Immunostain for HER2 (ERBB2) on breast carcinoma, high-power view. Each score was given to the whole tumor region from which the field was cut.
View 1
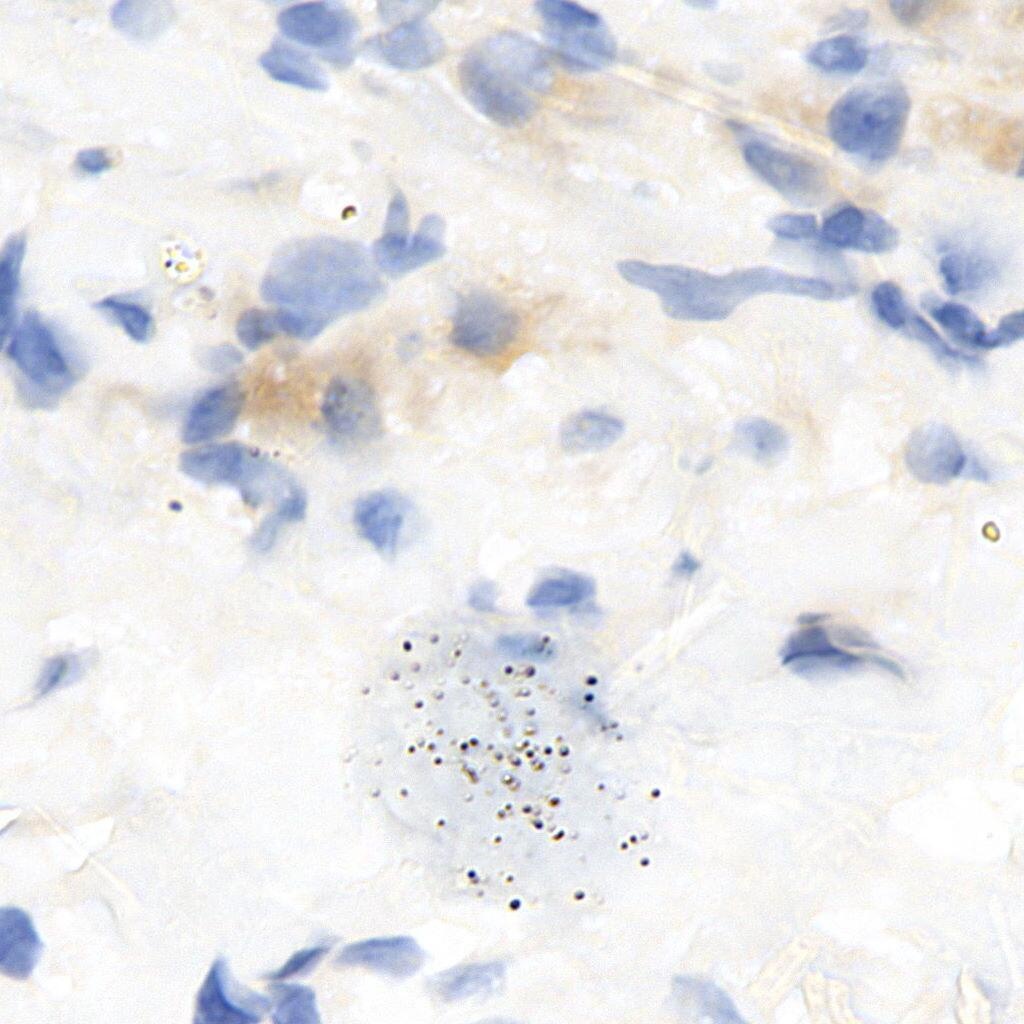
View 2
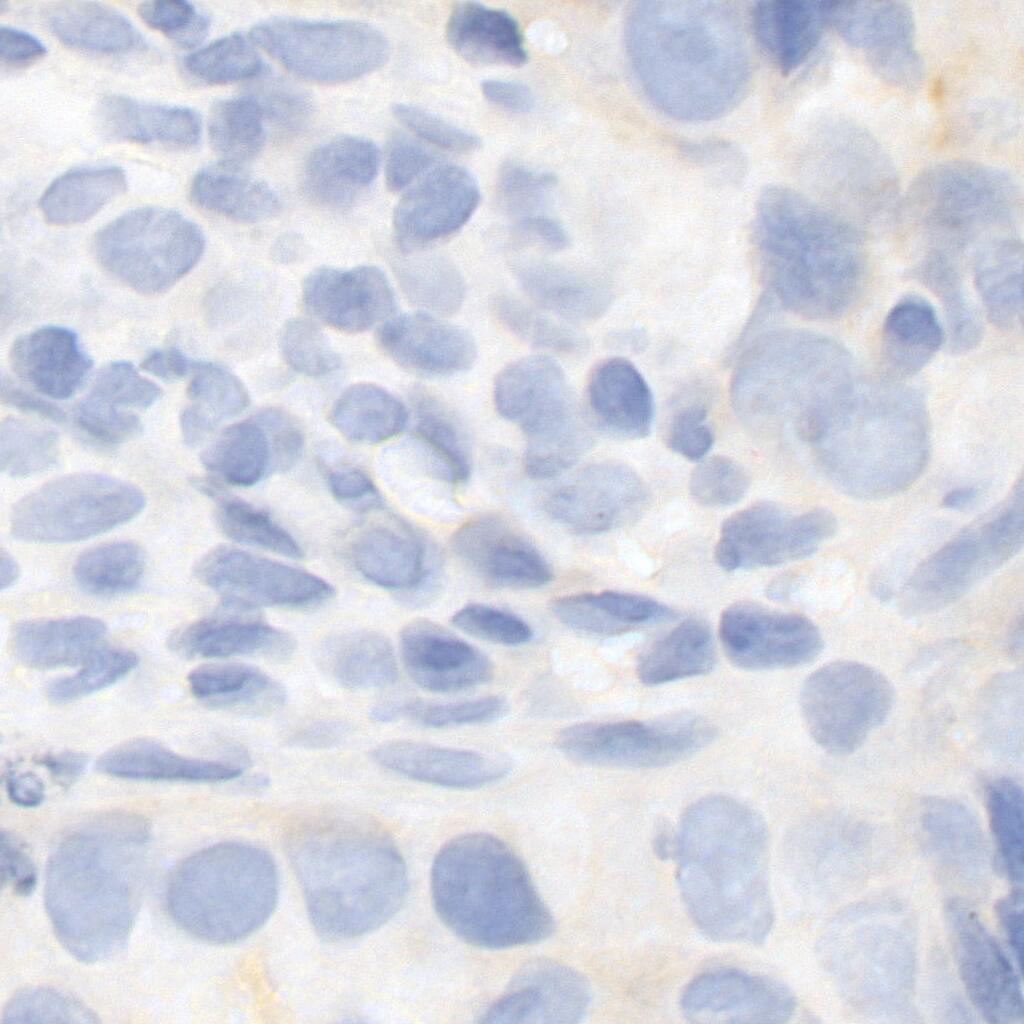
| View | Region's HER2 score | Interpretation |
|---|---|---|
| 1 | 0 | negative |
| 2 | 0 | negative |